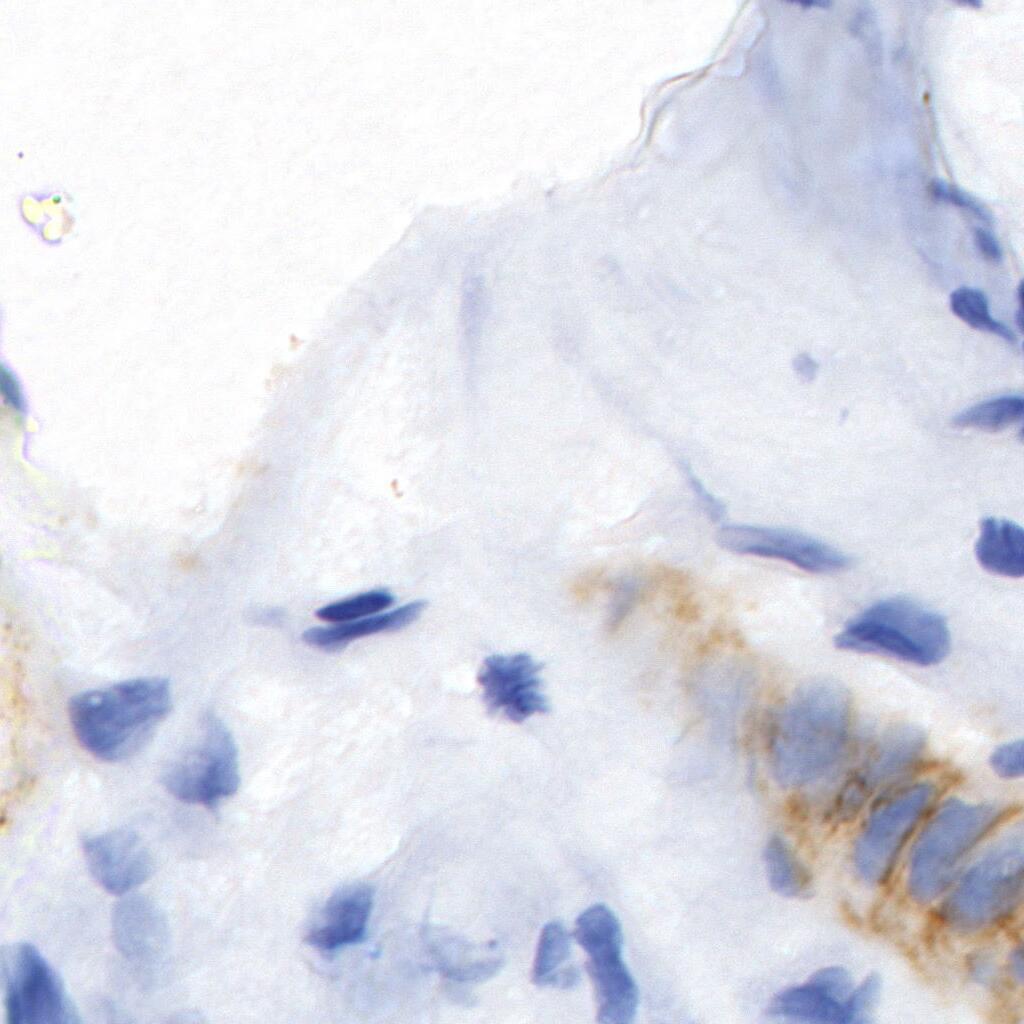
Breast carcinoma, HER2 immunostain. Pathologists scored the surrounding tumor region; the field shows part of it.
IHC score of the tumor region: 1+
Interpretation: negative